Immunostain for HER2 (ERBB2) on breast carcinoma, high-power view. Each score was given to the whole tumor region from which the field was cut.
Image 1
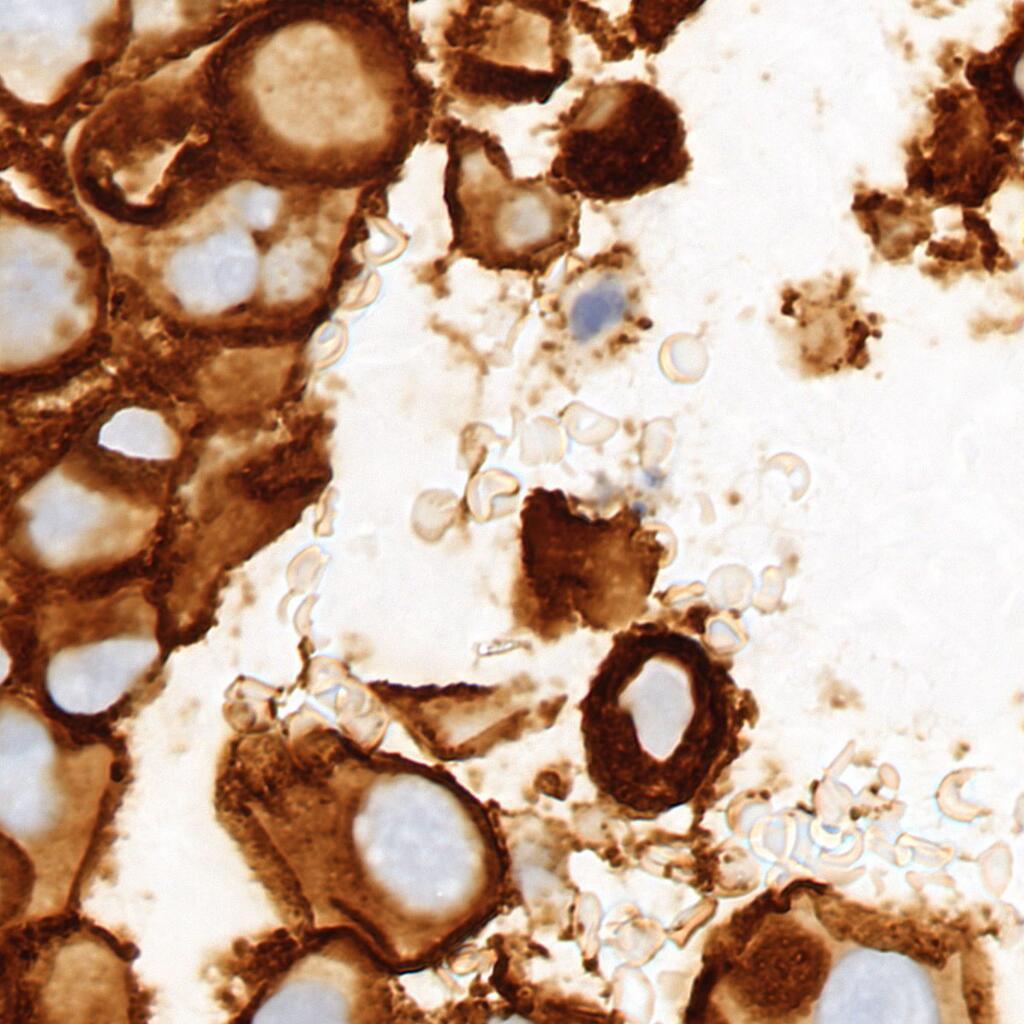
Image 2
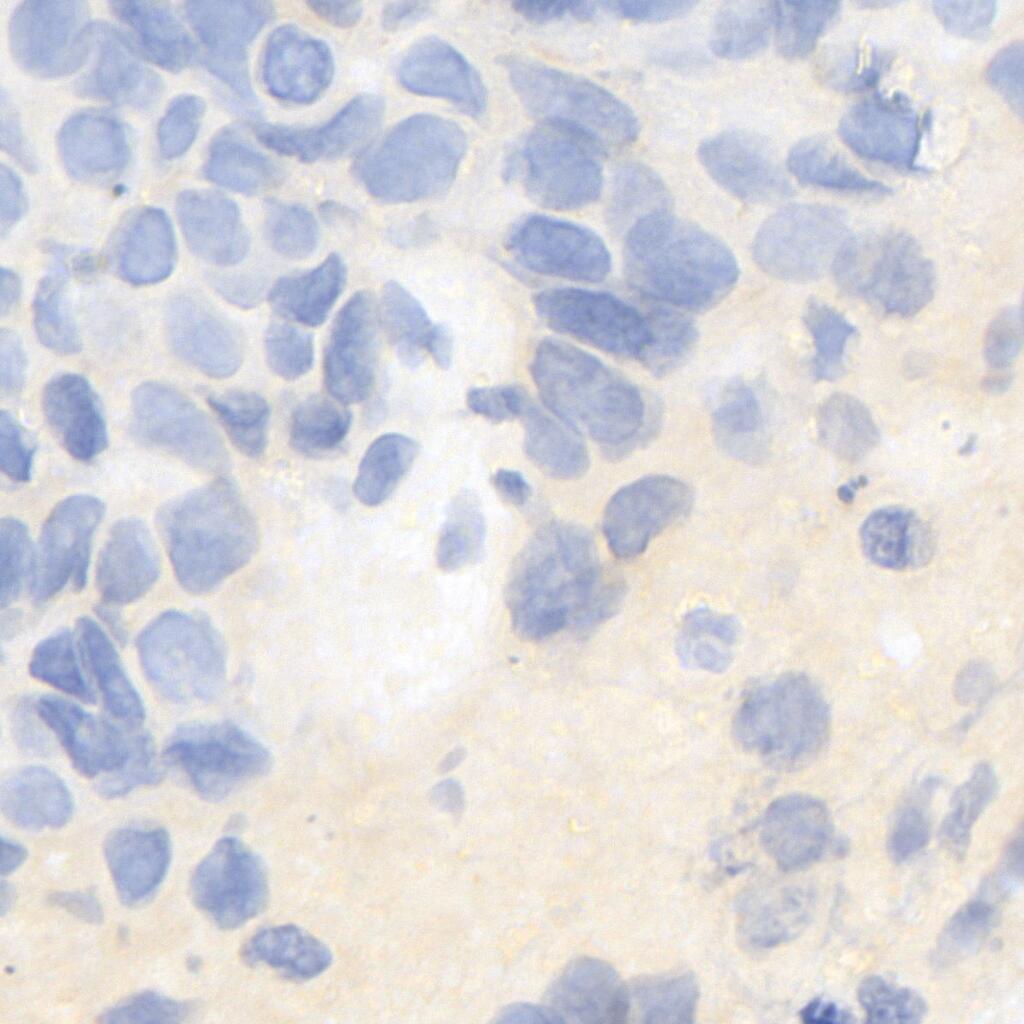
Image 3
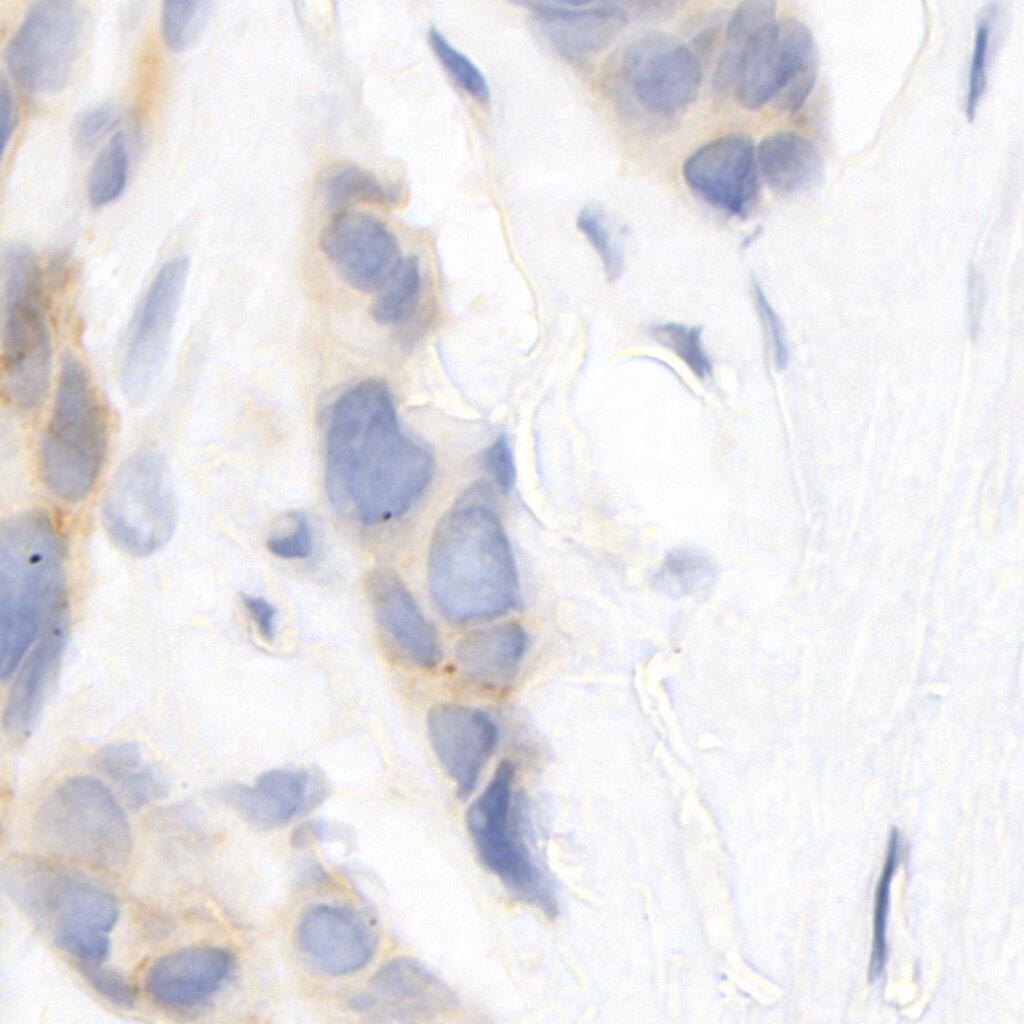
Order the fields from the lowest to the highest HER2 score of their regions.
Image 2 (0), Image 3 (1+), Image 1 (3+).
Image 1: positive.
Image 2: negative.
Image 3: negative.